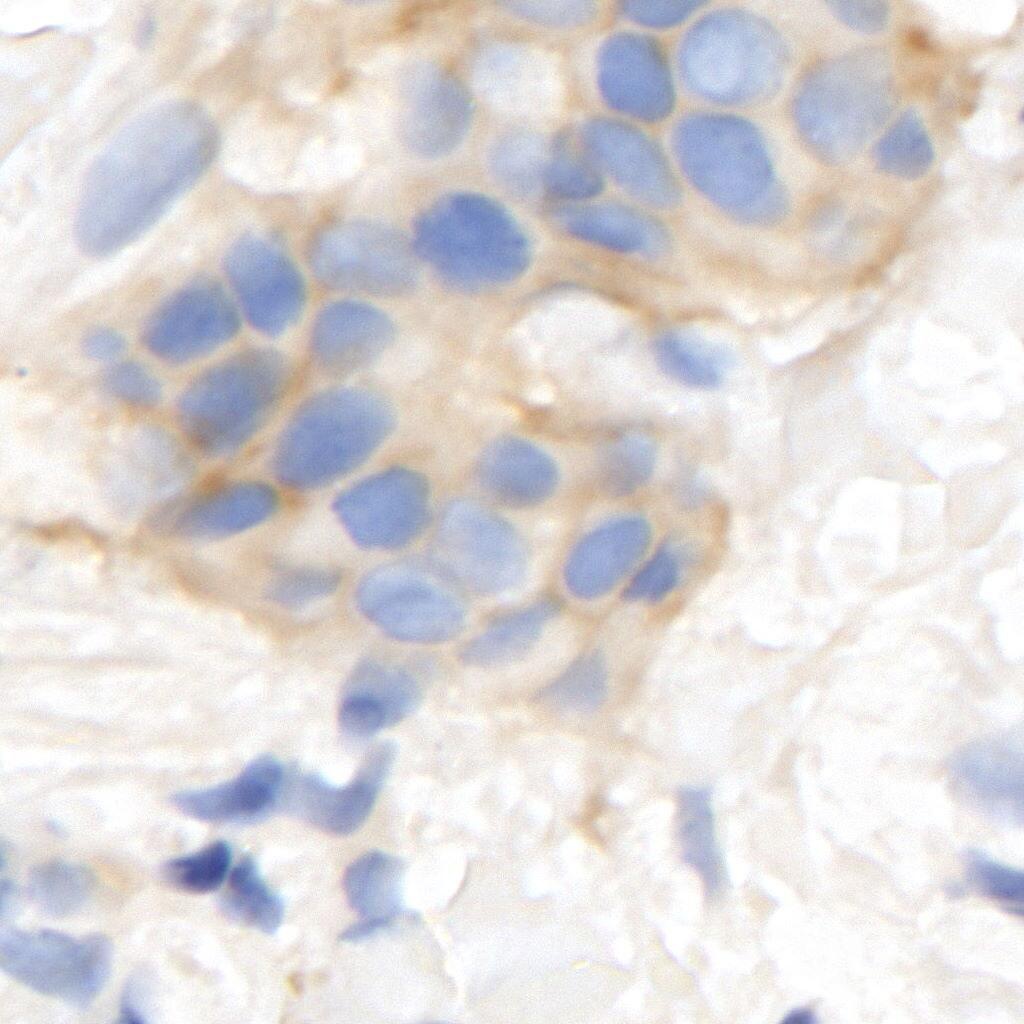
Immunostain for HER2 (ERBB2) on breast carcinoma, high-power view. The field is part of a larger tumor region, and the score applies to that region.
Region's HER2 IHC score: 1+ (negative).